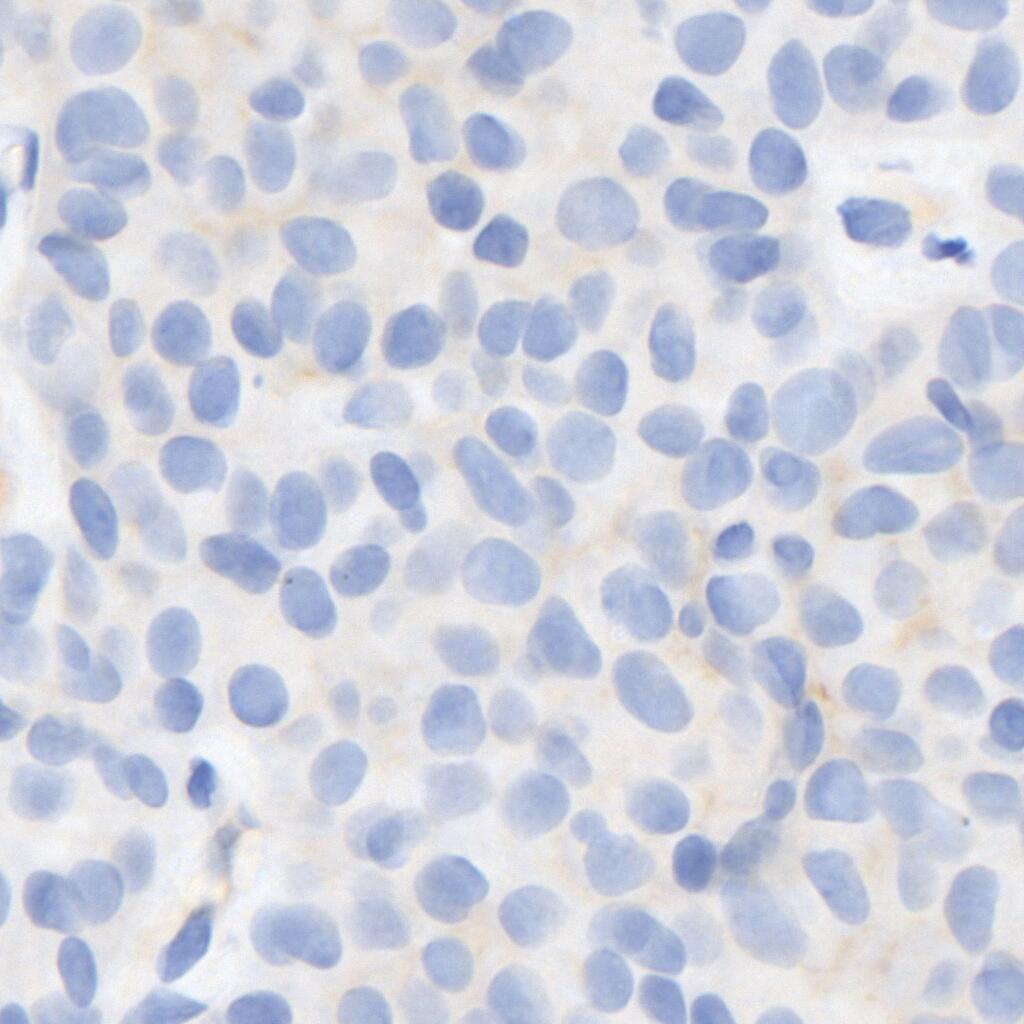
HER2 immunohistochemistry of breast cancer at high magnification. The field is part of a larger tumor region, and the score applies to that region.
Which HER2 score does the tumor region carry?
The region is negative for HER2 by immunohistochemistry (score 0).